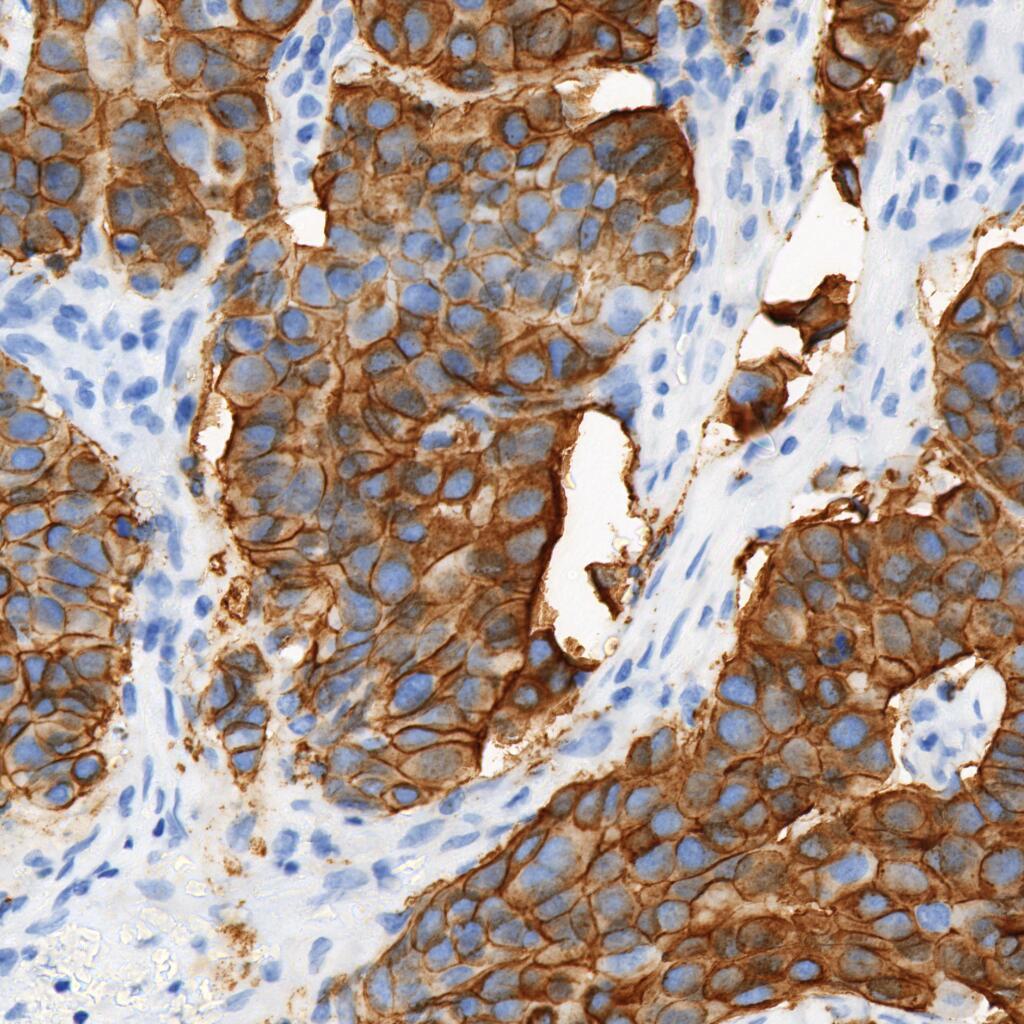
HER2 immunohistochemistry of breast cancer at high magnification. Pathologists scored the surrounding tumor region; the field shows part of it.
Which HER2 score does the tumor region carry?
The region scores 3+, which is positive.